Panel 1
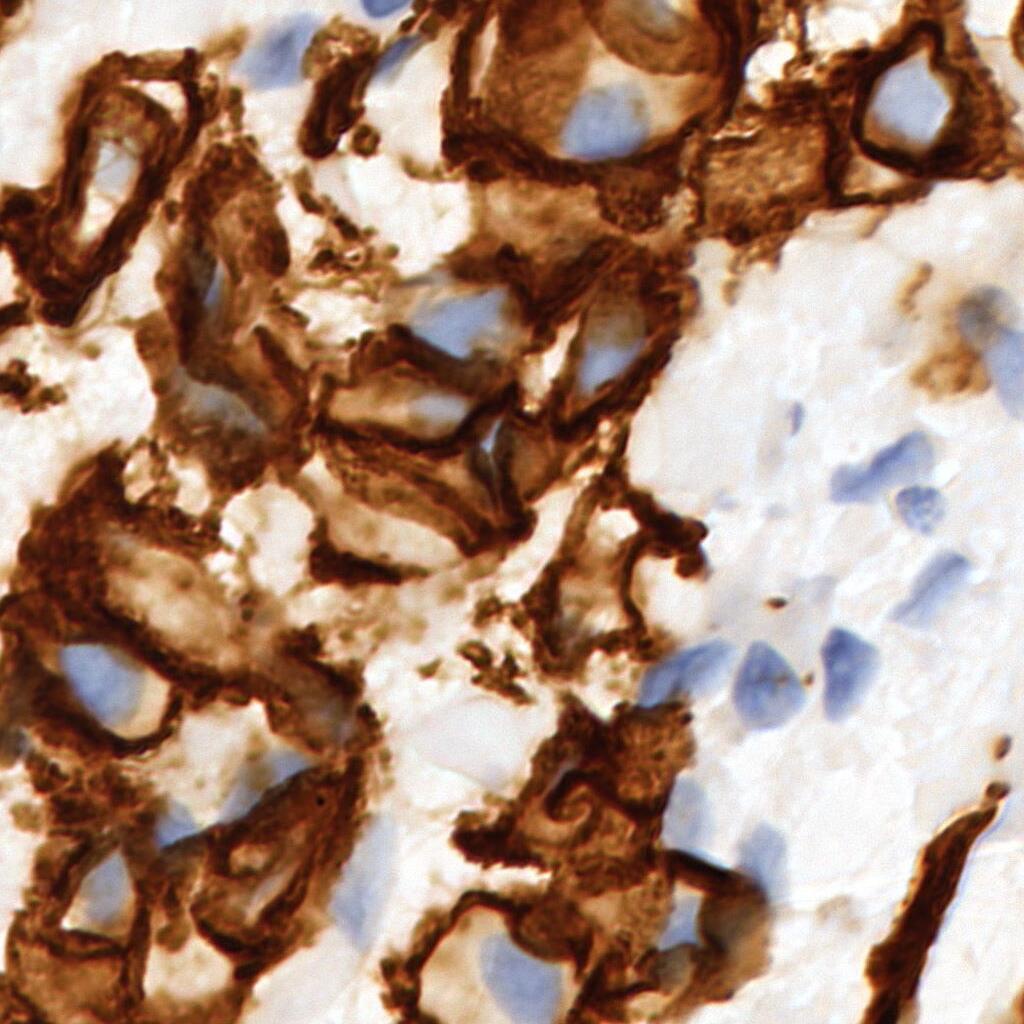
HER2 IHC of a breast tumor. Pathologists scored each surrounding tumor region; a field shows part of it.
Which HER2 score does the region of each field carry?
The region scores 3+, which is positive.
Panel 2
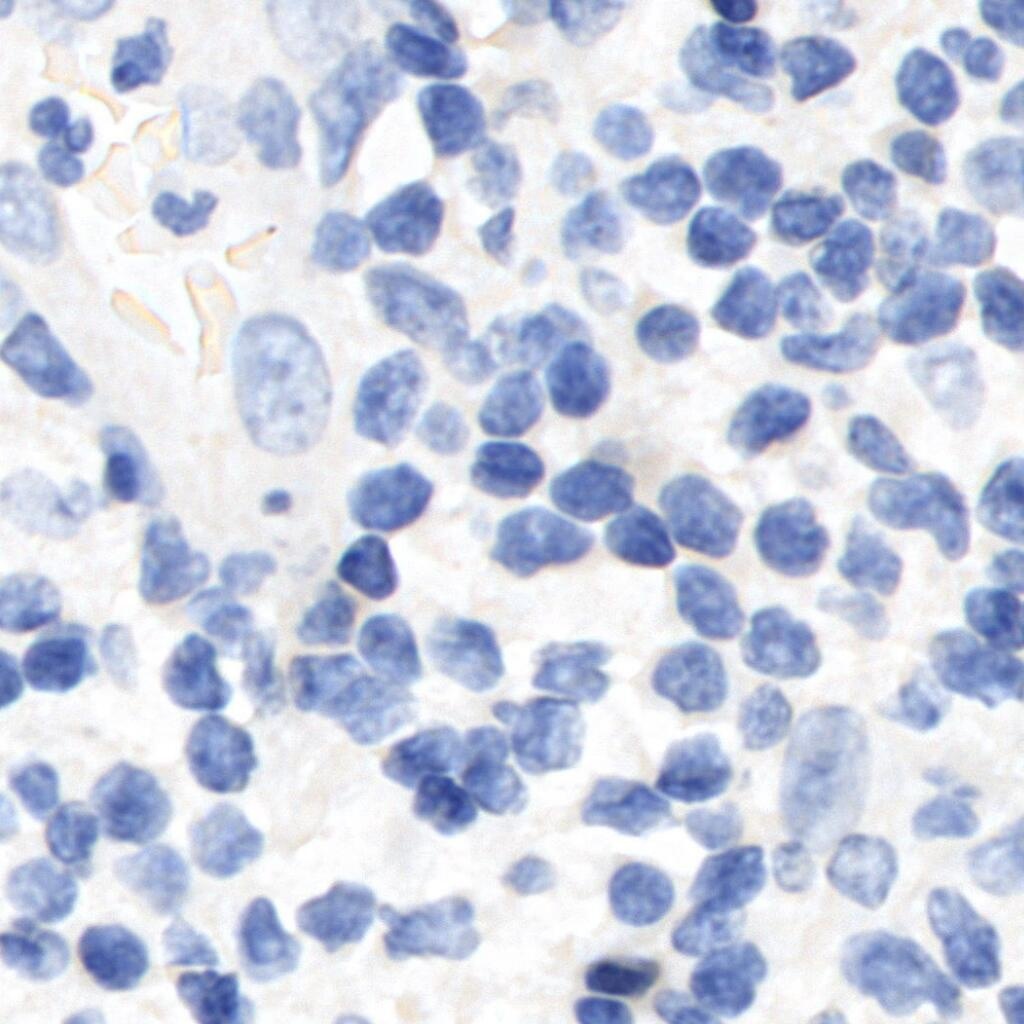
The region is negative for HER2 by immunohistochemistry (score 0).
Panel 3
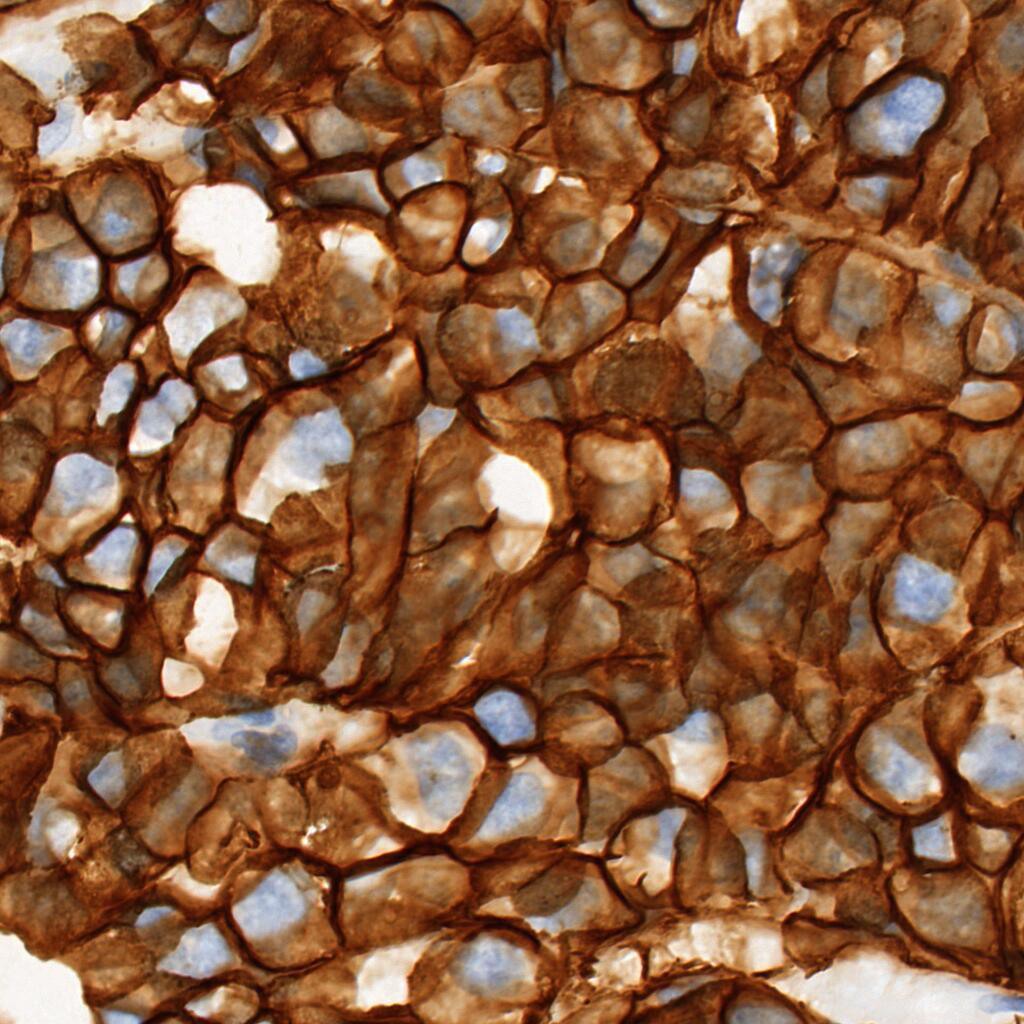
Region's HER2 IHC score: 3+, positive. This score means strong, complete circumferential membrane staining in more than 10% of tumor cells.